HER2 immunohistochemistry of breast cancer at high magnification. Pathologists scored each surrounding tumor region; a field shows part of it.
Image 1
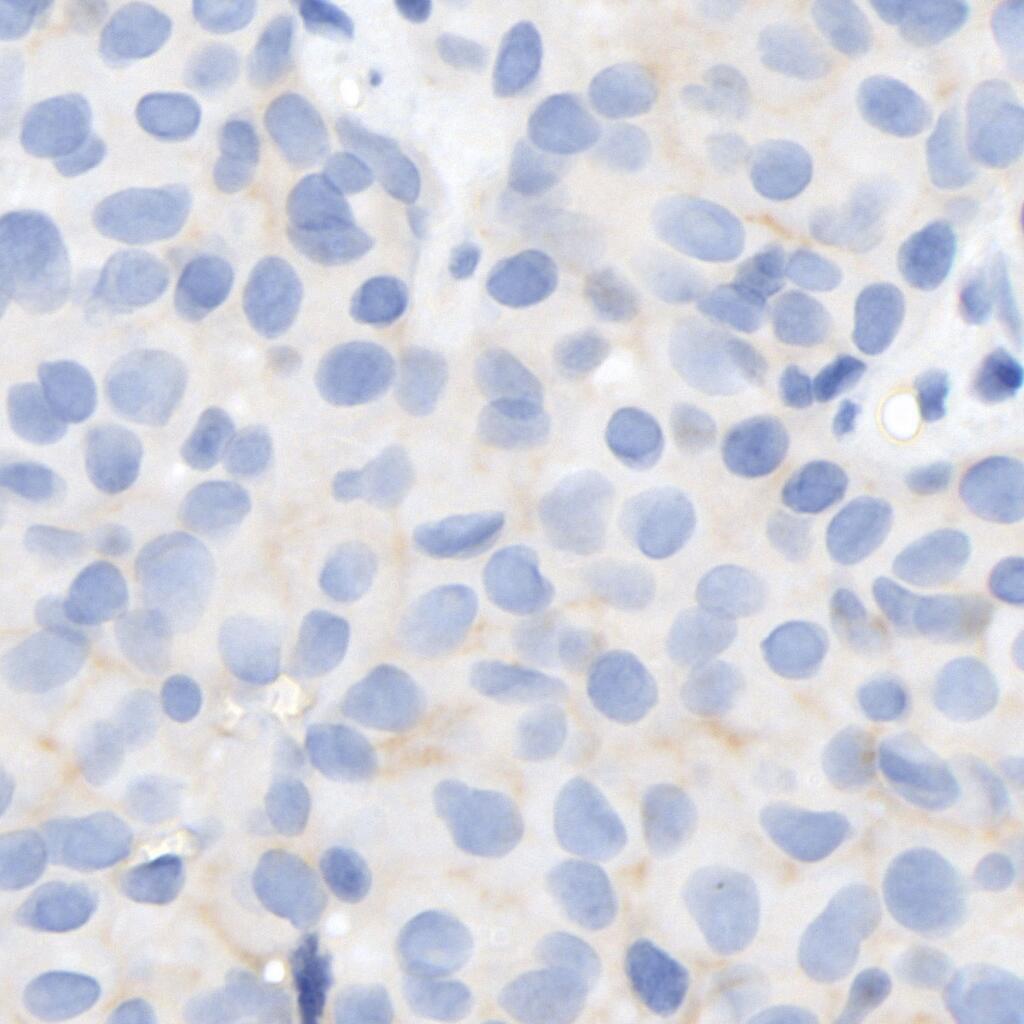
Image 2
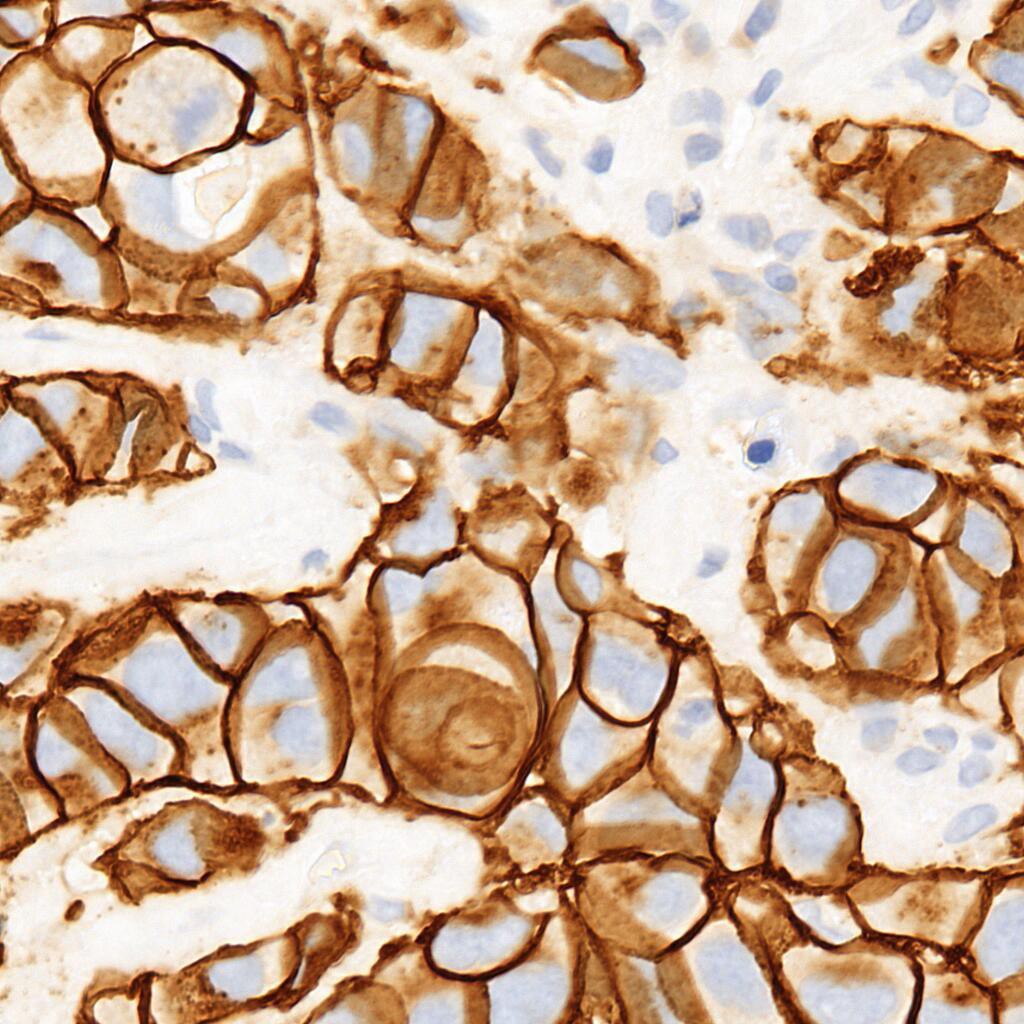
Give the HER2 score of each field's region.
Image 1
The region scores 0, which is negative.
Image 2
The region scores 3+, a score defined as strong, complete circumferential membrane staining in more than 10% of tumor cells. The result is positive.